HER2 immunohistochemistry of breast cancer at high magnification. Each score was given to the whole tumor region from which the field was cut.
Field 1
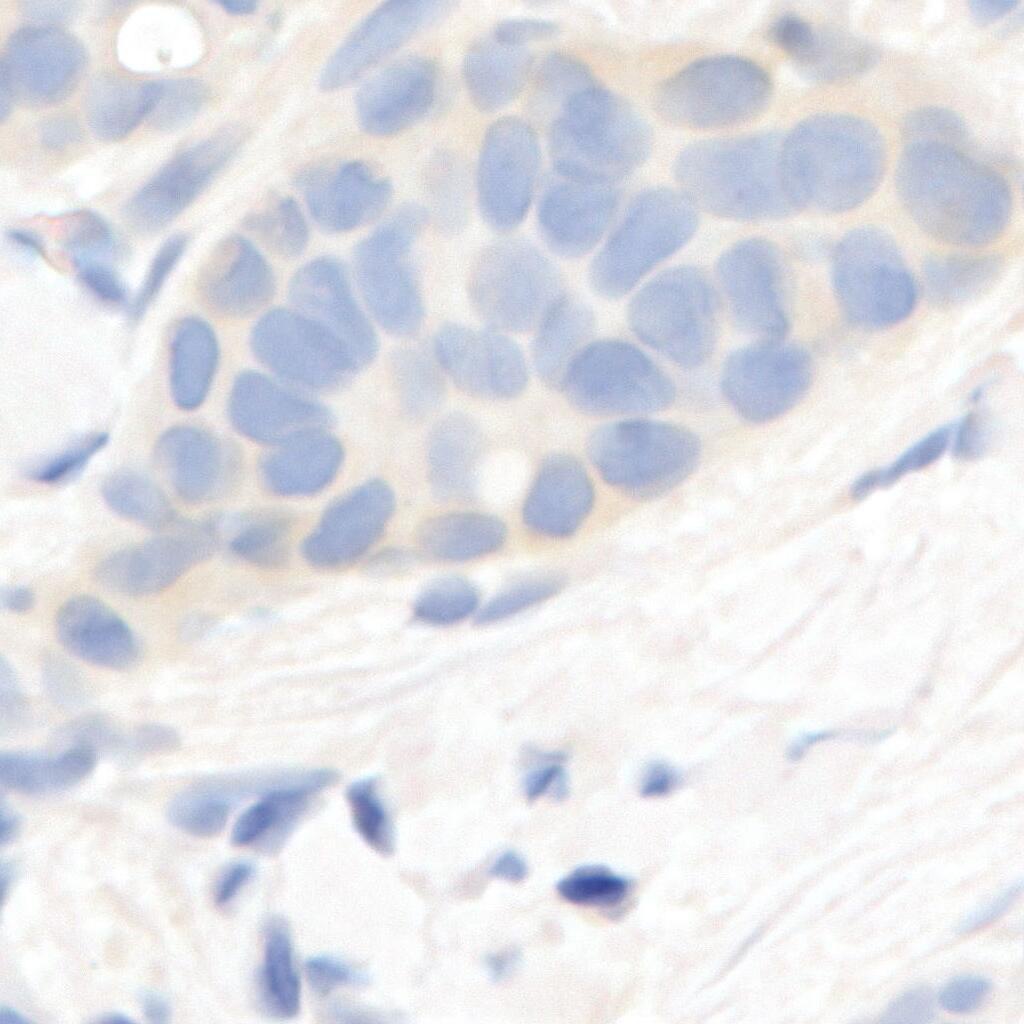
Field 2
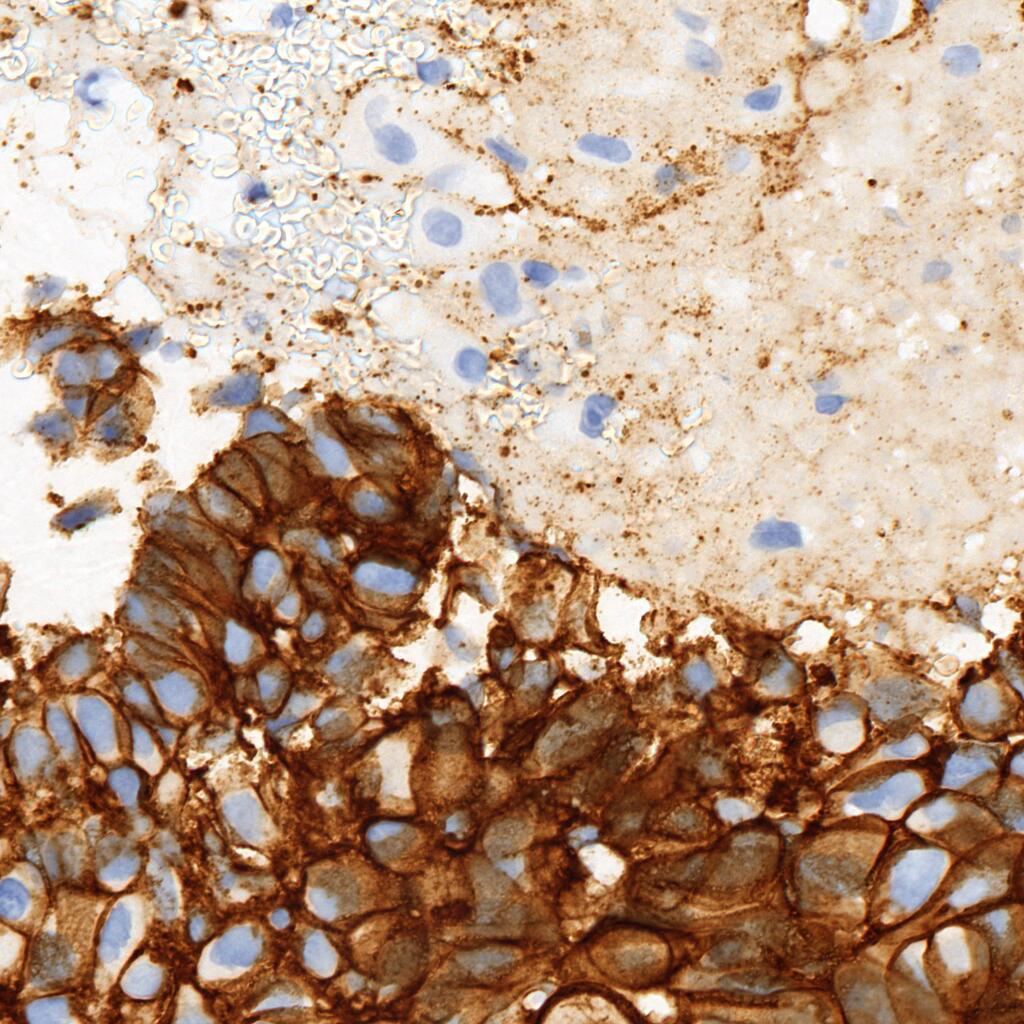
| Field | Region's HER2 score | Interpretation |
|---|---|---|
| 1 | 0 | negative |
| 2 | 3+ | positive |